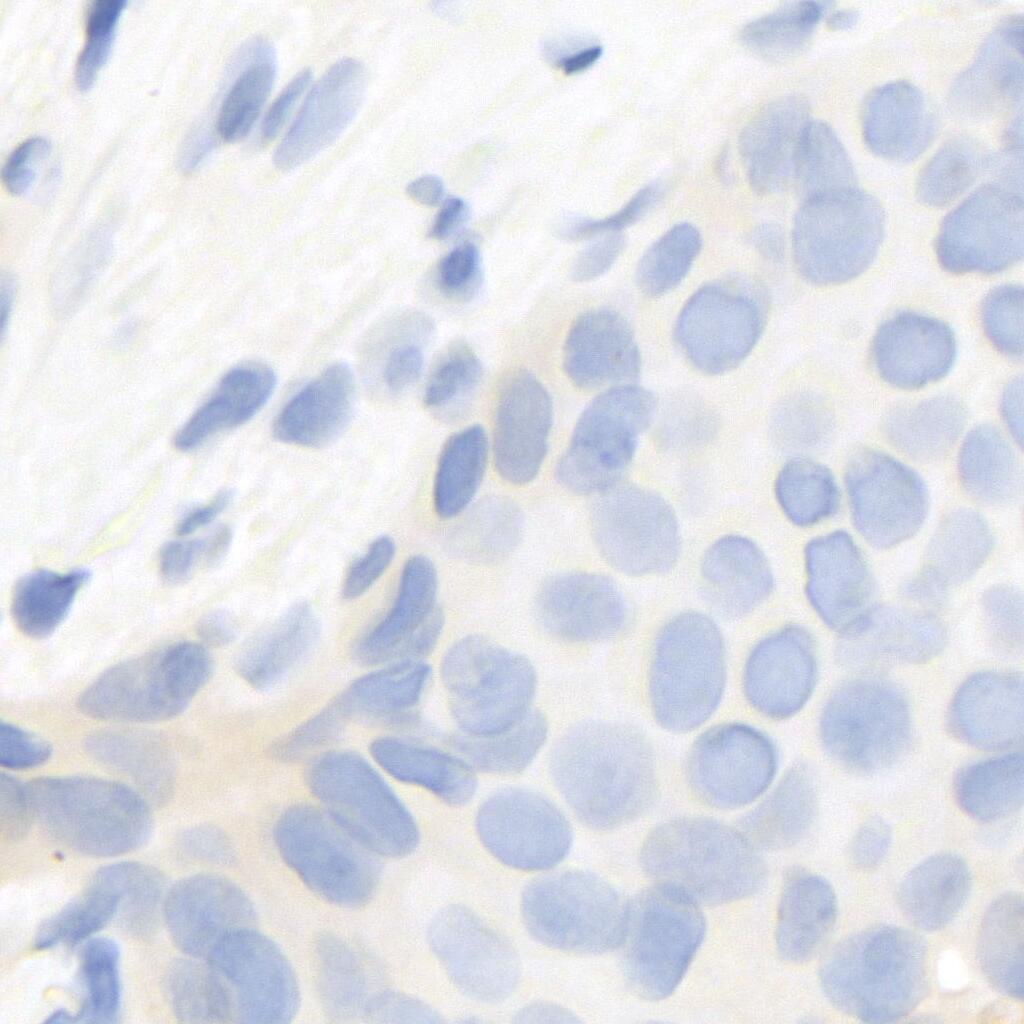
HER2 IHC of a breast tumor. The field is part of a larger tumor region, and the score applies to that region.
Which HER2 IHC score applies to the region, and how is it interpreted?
IHC score of the tumor region: 0, negative.